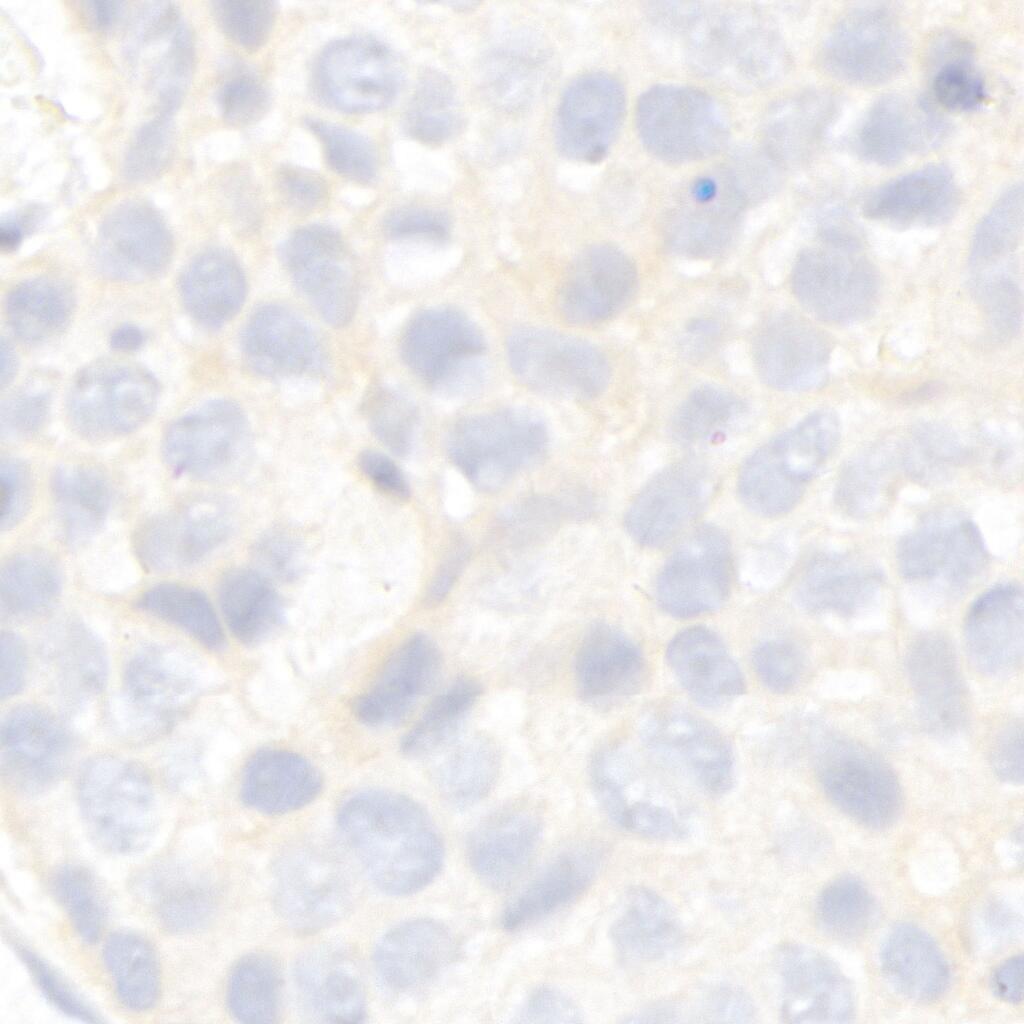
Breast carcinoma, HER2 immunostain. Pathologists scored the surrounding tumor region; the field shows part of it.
The region is negative for HER2 by immunohistochemistry (score 0). One field does not decide a patient's score, which is read over all tumor cells in the specimen.